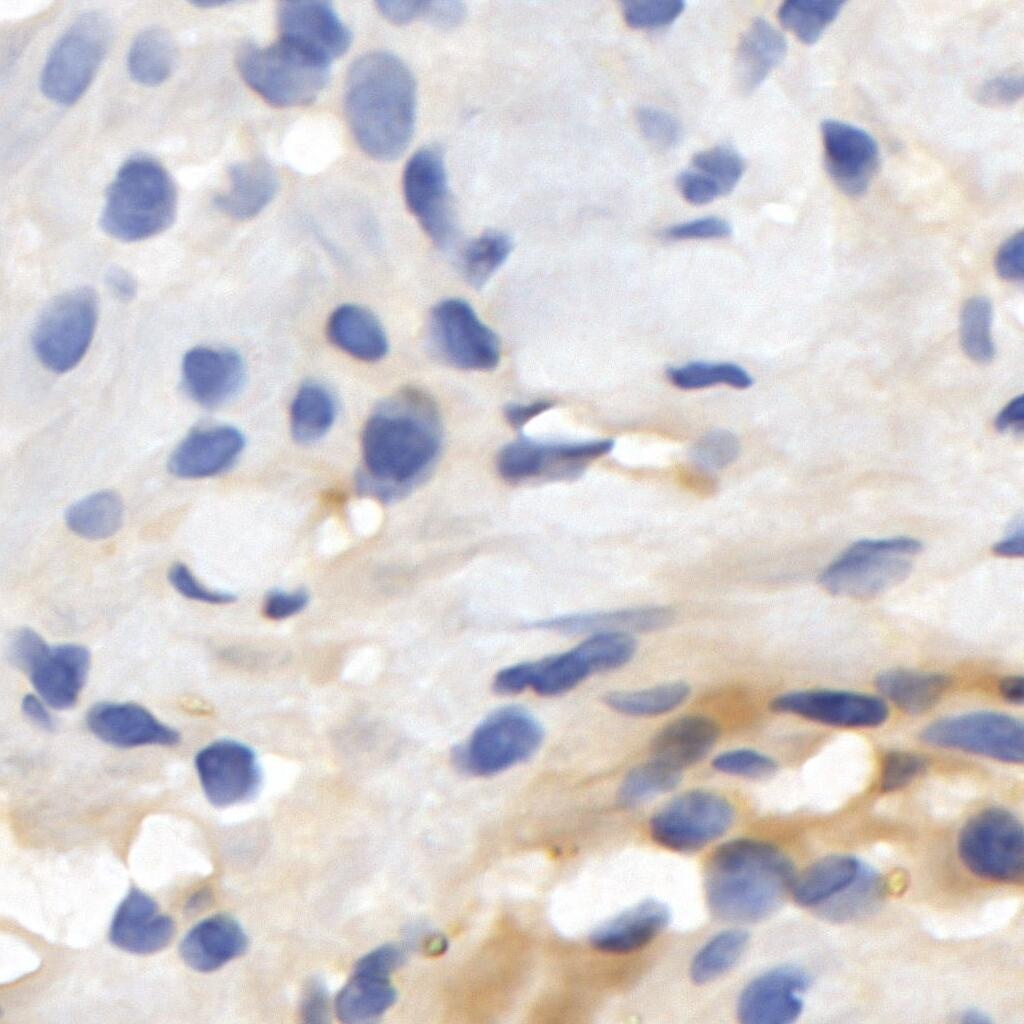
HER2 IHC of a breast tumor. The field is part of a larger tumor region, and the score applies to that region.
Region's HER2 IHC score: 0
Interpretation: negative